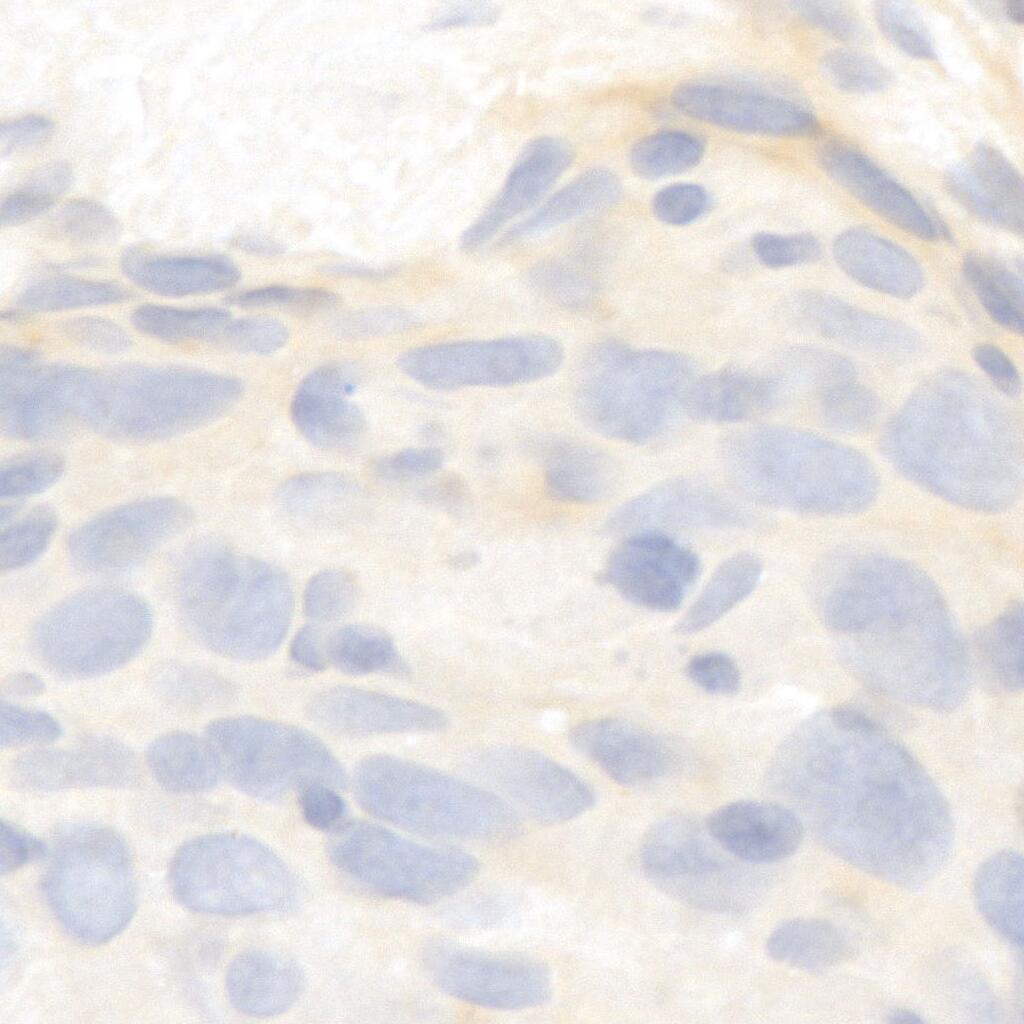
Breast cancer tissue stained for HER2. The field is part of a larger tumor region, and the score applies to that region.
IHC score of the tumor region: 1+
Interpretation: negative